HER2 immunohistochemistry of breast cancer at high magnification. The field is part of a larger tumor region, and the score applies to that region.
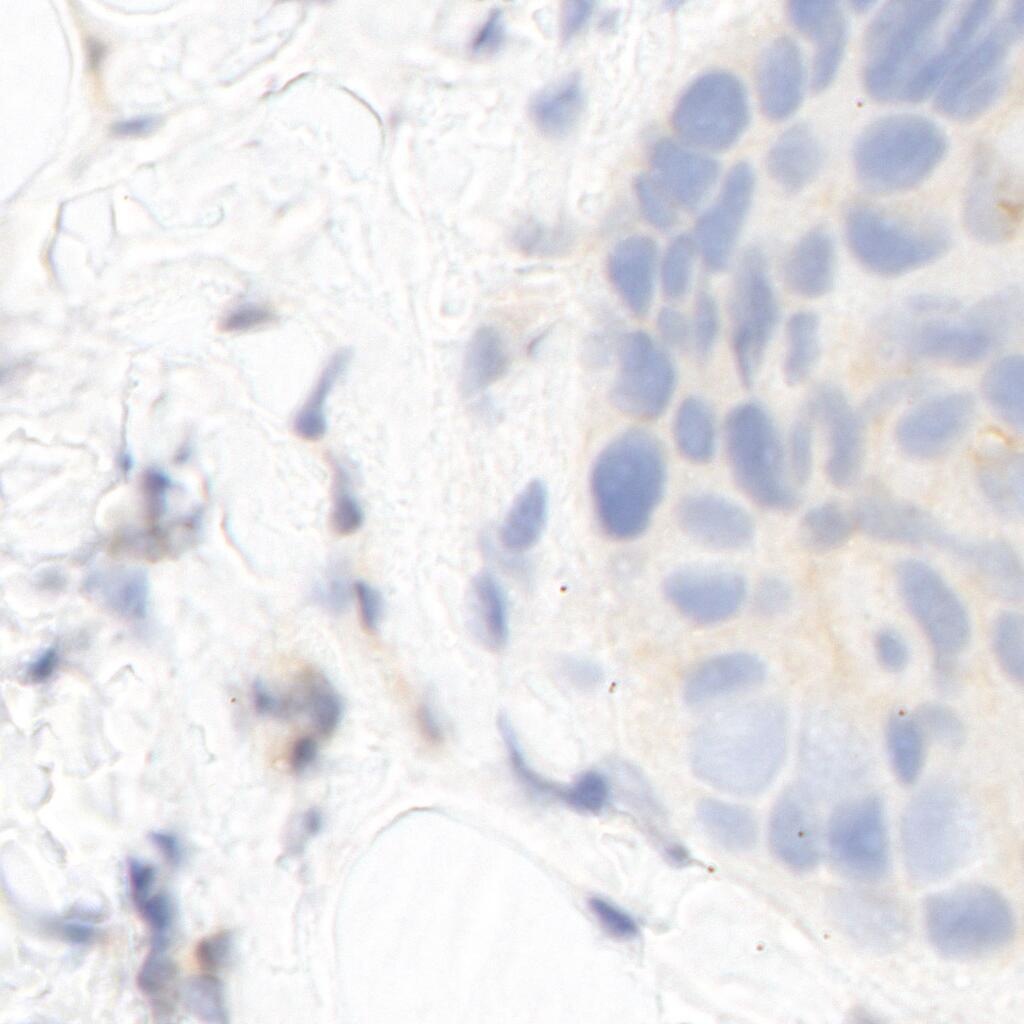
HER2 score of the region: 0 (negative). One field does not decide a patient's score, which is read over all tumor cells in the specimen.